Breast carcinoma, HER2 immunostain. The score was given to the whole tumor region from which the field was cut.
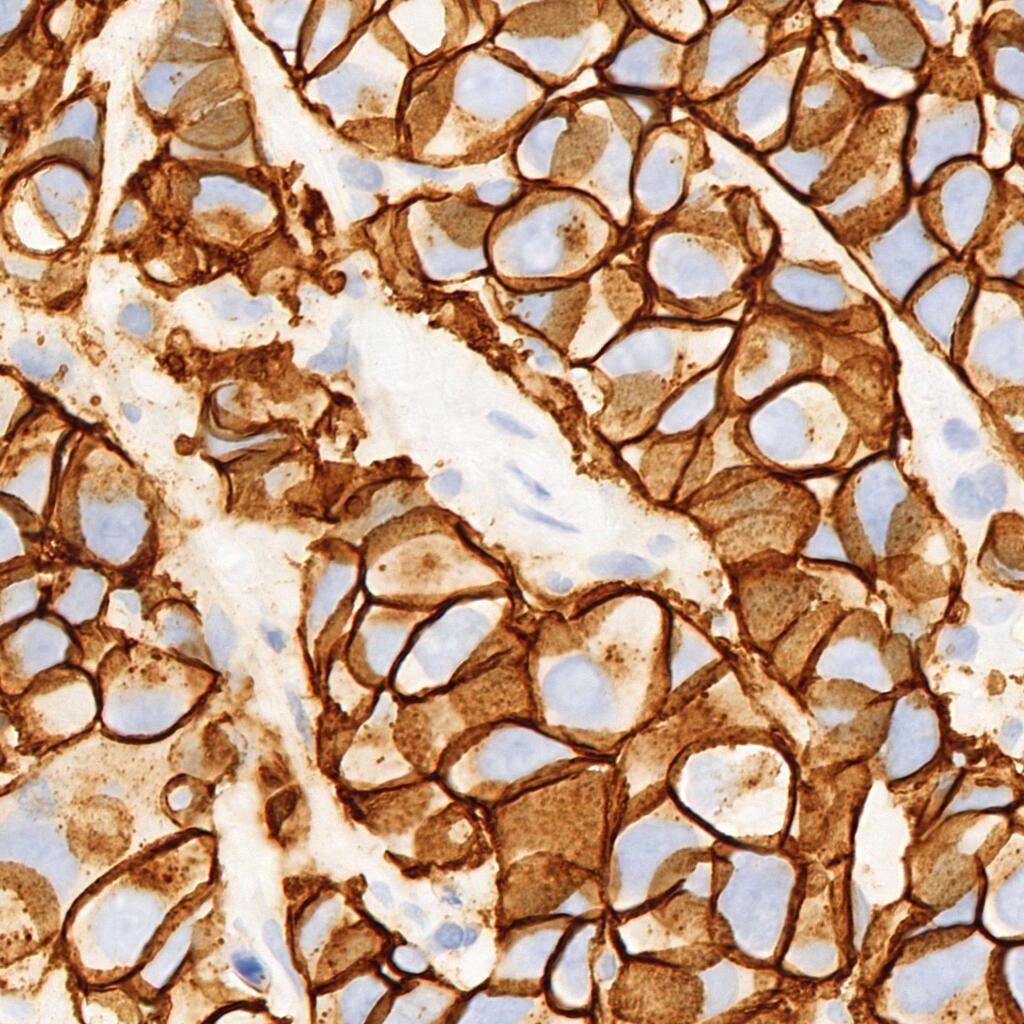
IHC score of the tumor region: 3+ (positive).